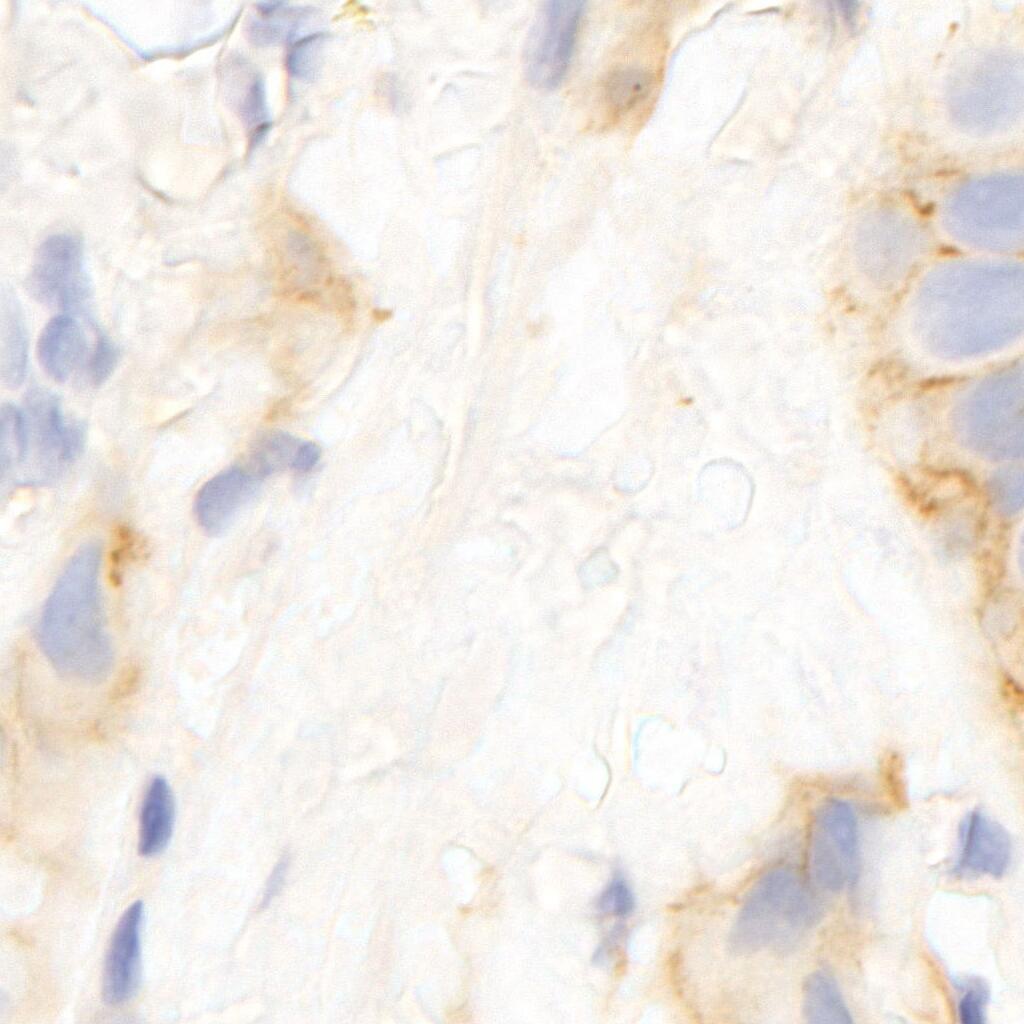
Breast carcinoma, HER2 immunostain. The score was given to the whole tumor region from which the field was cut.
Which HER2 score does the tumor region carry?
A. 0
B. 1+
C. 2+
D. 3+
B. 1+